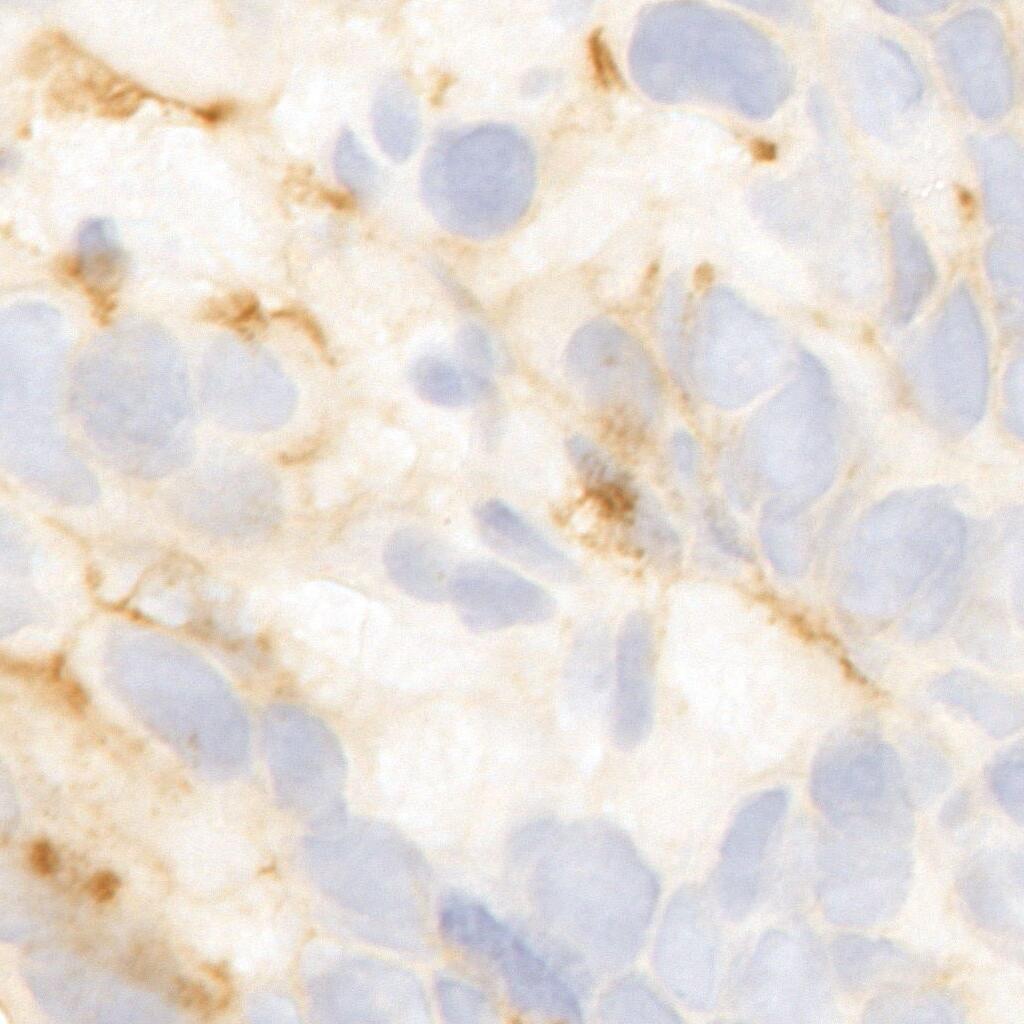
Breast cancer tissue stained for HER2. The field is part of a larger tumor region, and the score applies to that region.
Region's HER2 IHC score: 1+, negative.